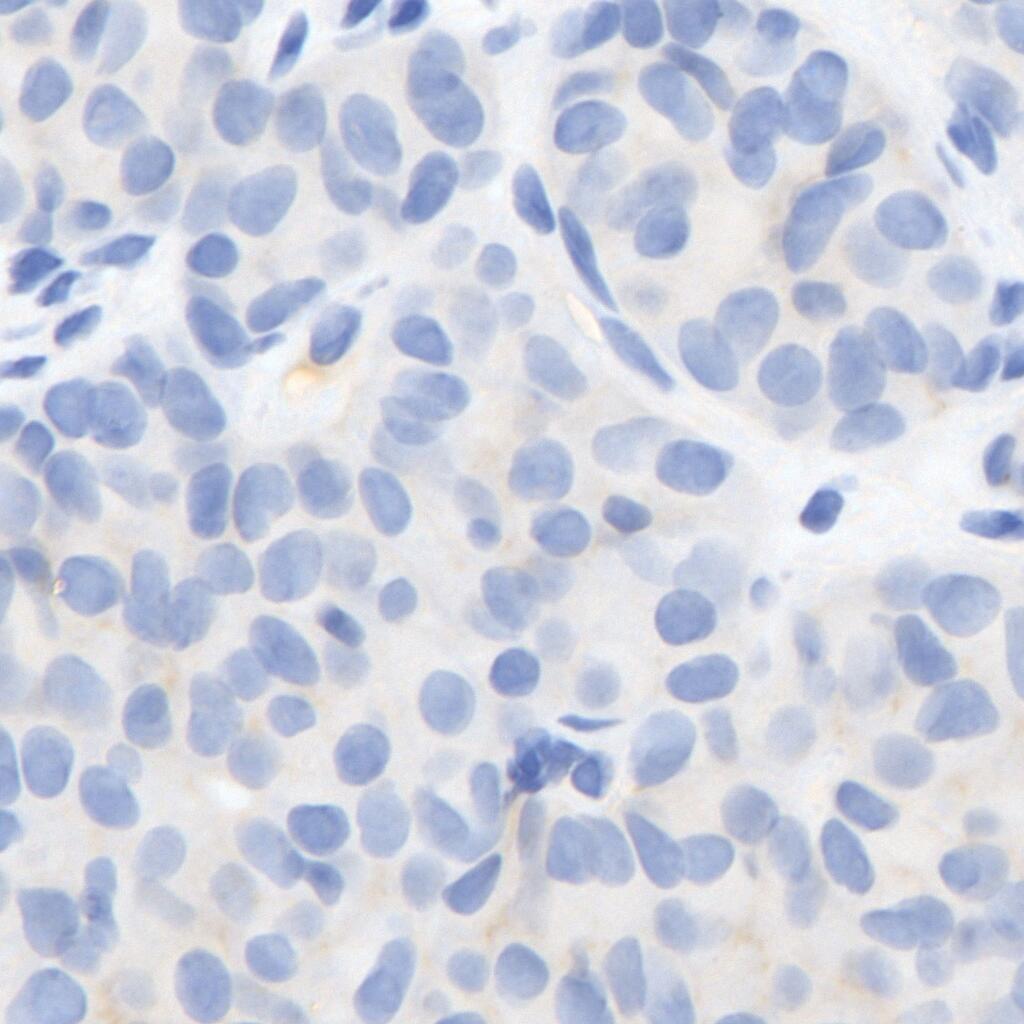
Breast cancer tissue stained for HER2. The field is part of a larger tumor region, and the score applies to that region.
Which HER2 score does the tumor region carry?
Region's HER2 IHC score: 0, negative. One field does not decide a patient's score, which is read over all tumor cells in the specimen.